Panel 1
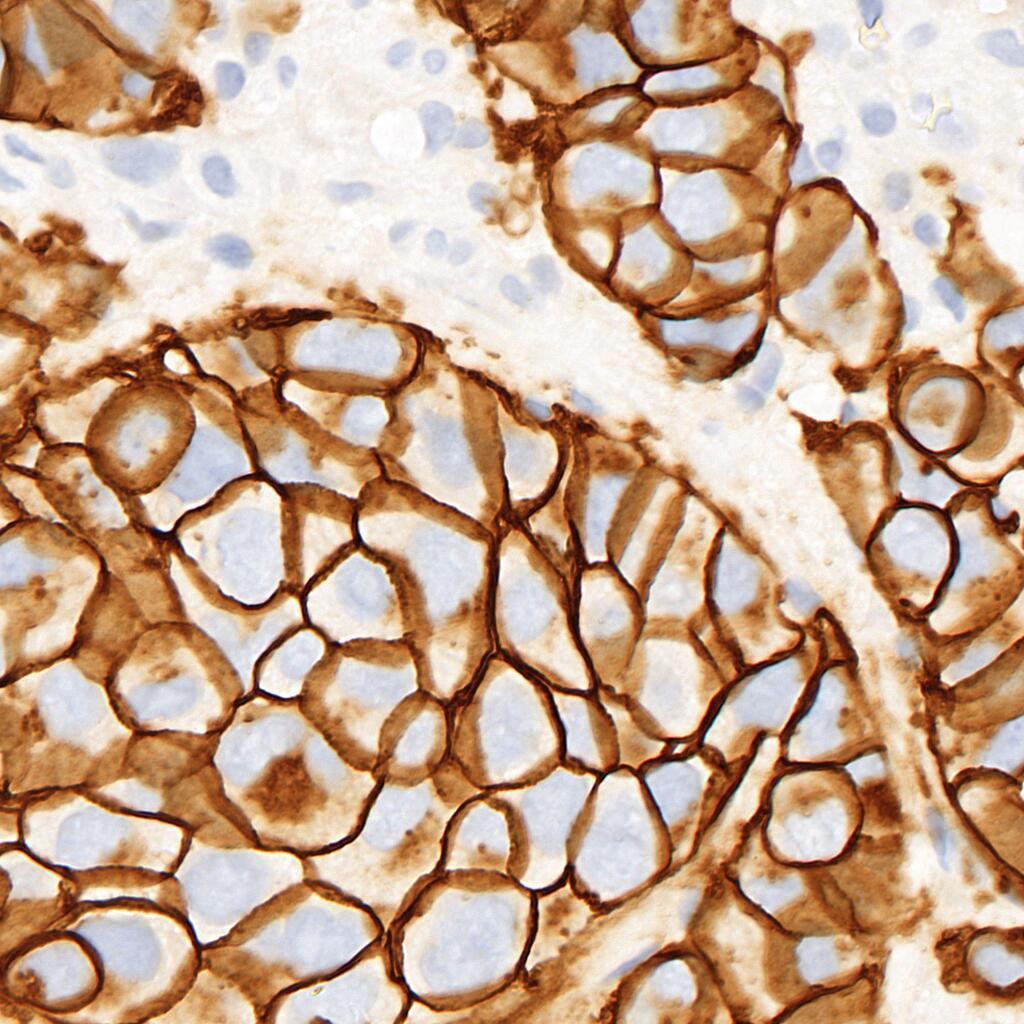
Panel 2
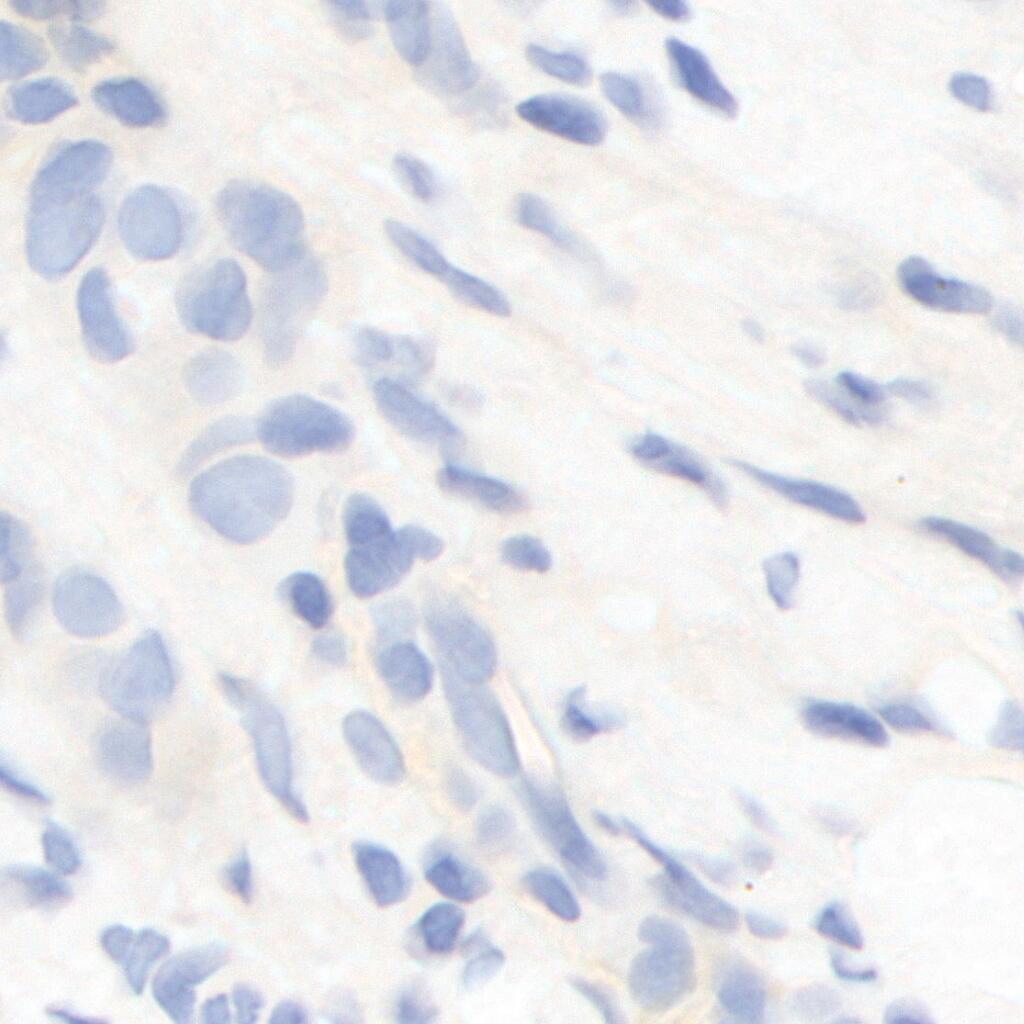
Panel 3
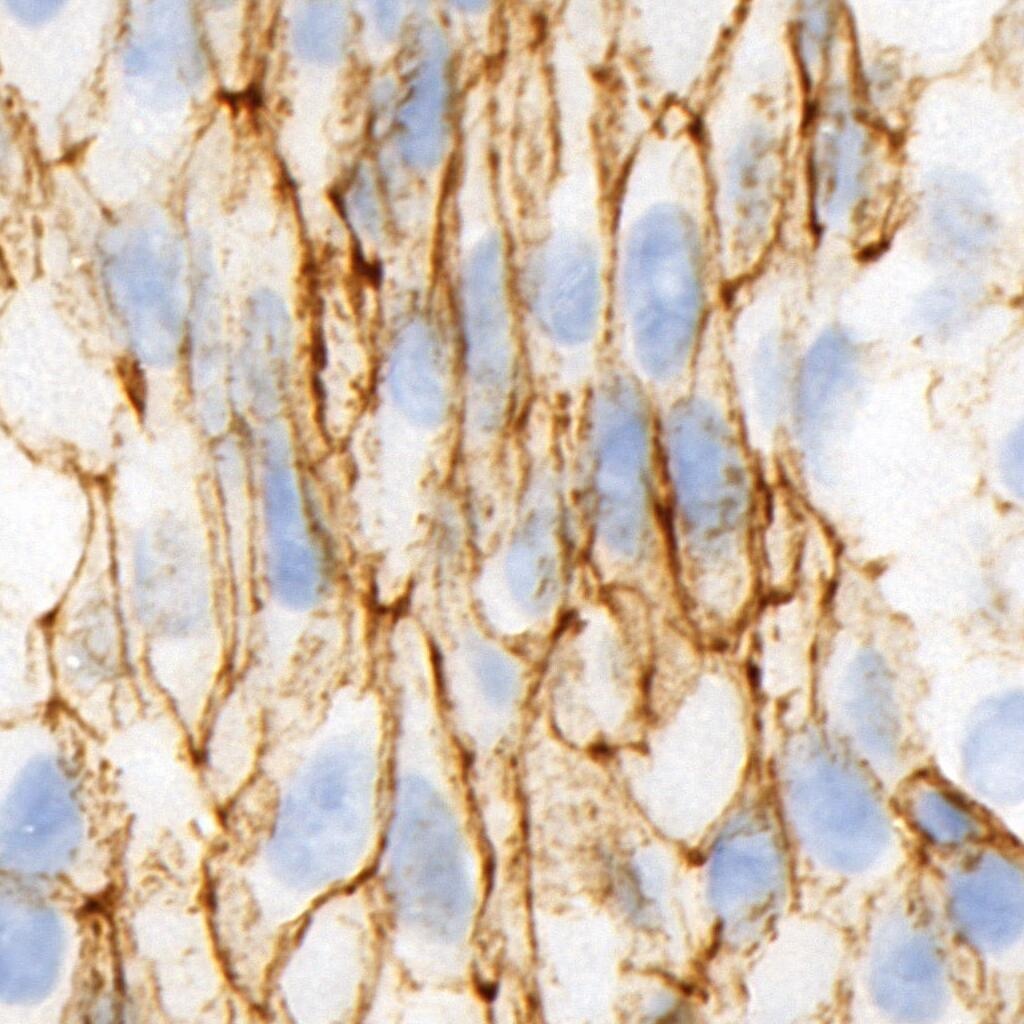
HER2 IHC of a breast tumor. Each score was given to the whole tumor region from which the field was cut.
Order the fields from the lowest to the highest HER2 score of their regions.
Panel 2 (0), Panel 3 (2+), Panel 1 (3+).
Panel 1: positive.
Panel 2: negative.
Panel 3: equivocal.